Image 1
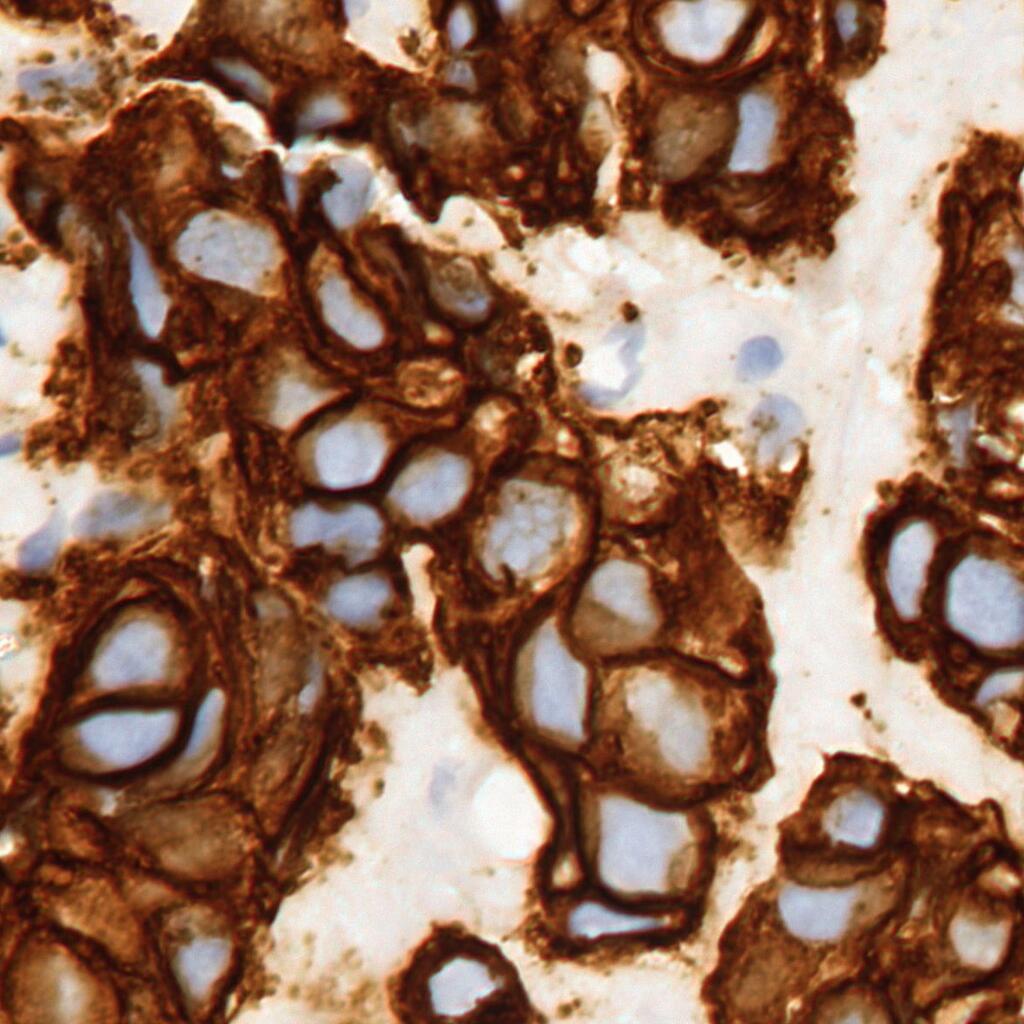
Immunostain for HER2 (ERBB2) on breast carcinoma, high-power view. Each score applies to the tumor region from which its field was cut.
Region's HER2 IHC score: 3+
Interpretation: positive
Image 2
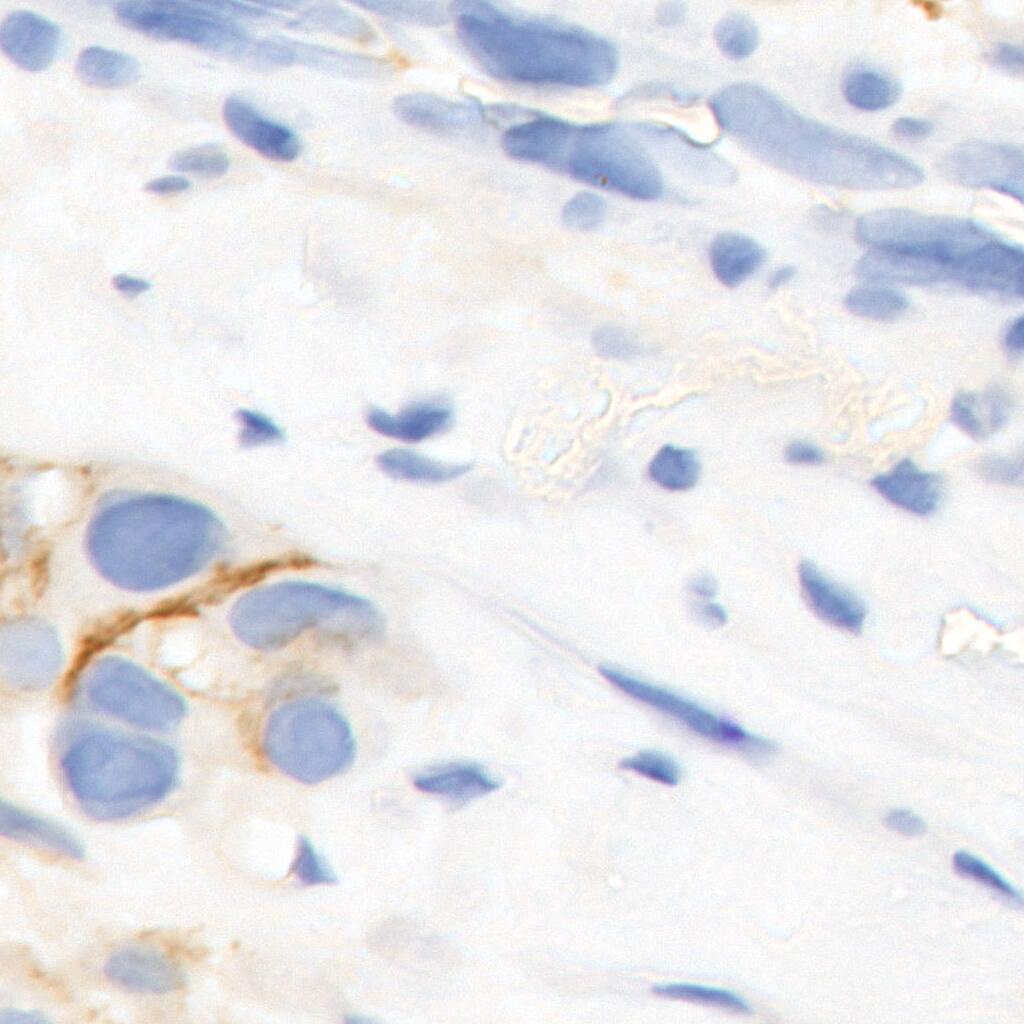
Region's HER2 IHC score: 1+
Interpretation: negative